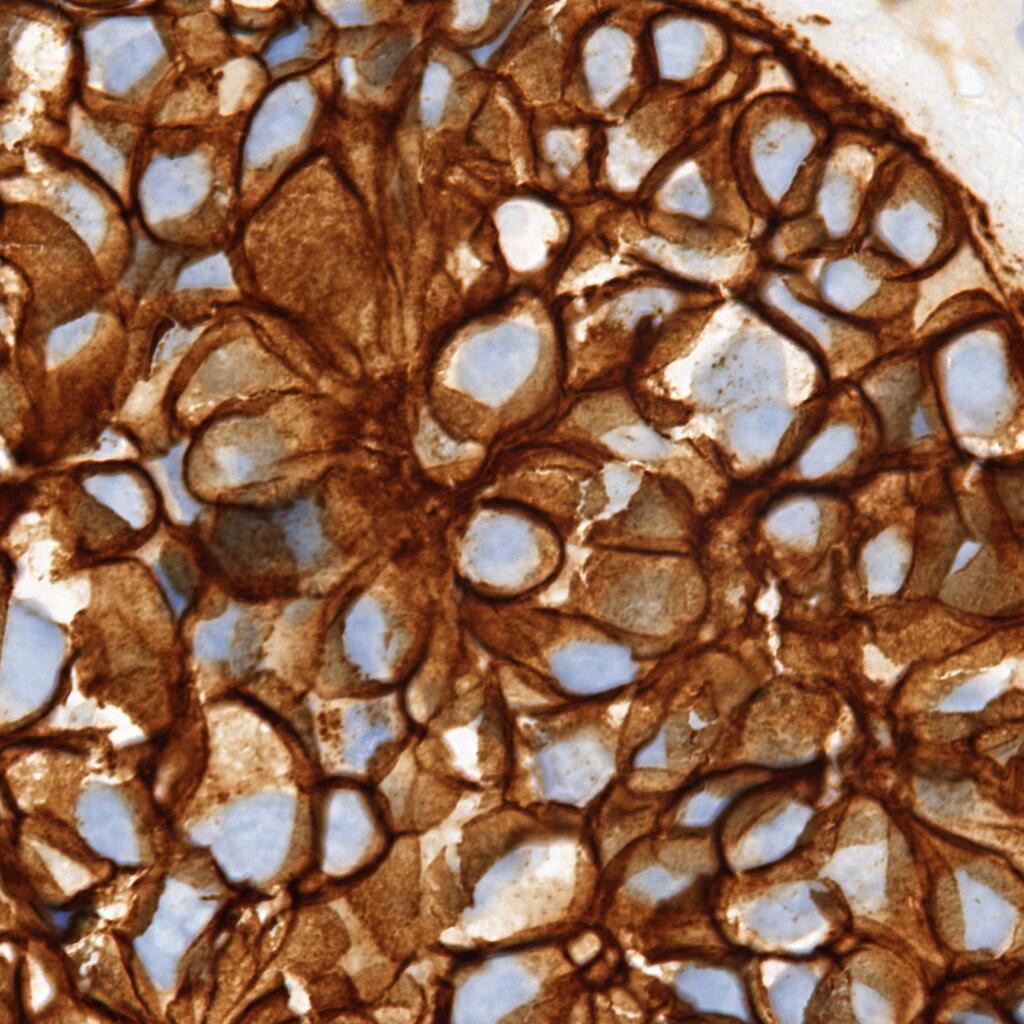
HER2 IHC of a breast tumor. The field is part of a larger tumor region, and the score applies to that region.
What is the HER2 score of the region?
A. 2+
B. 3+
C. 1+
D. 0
B. 3+